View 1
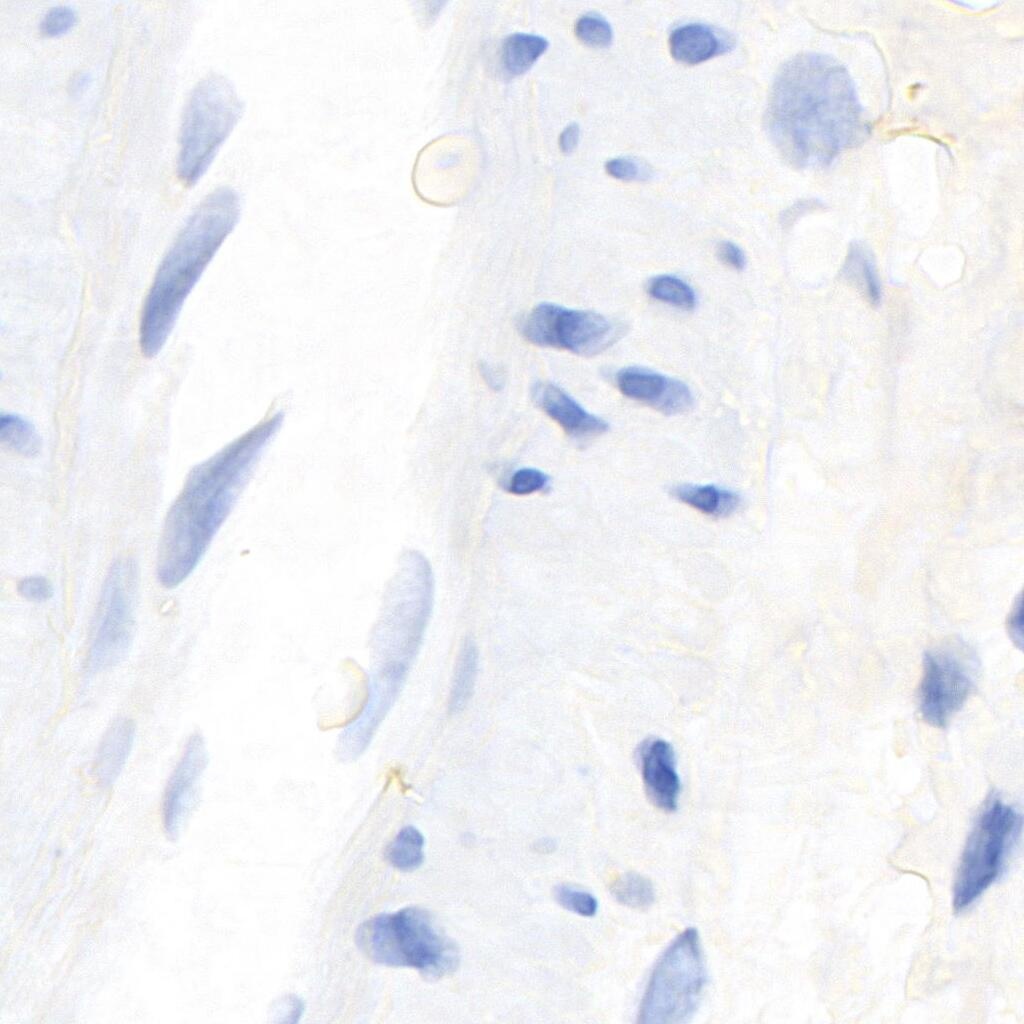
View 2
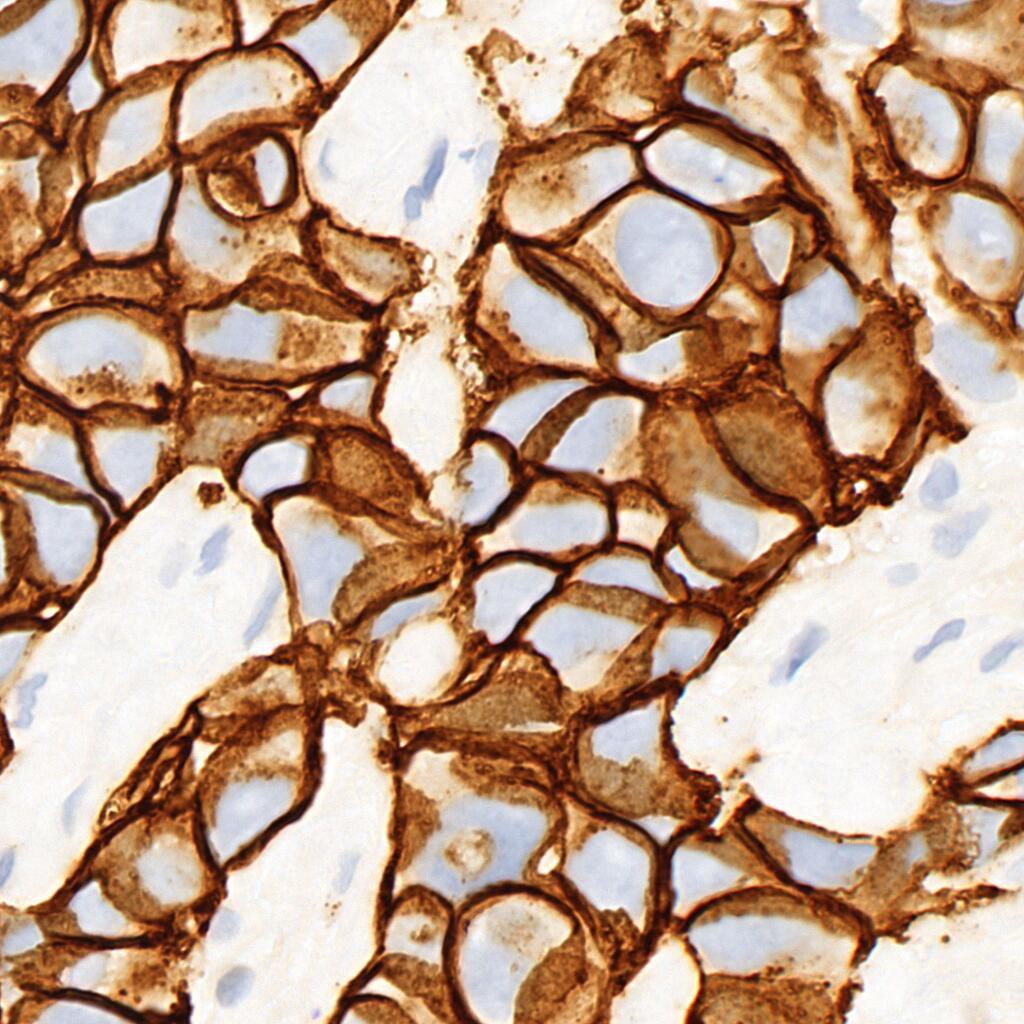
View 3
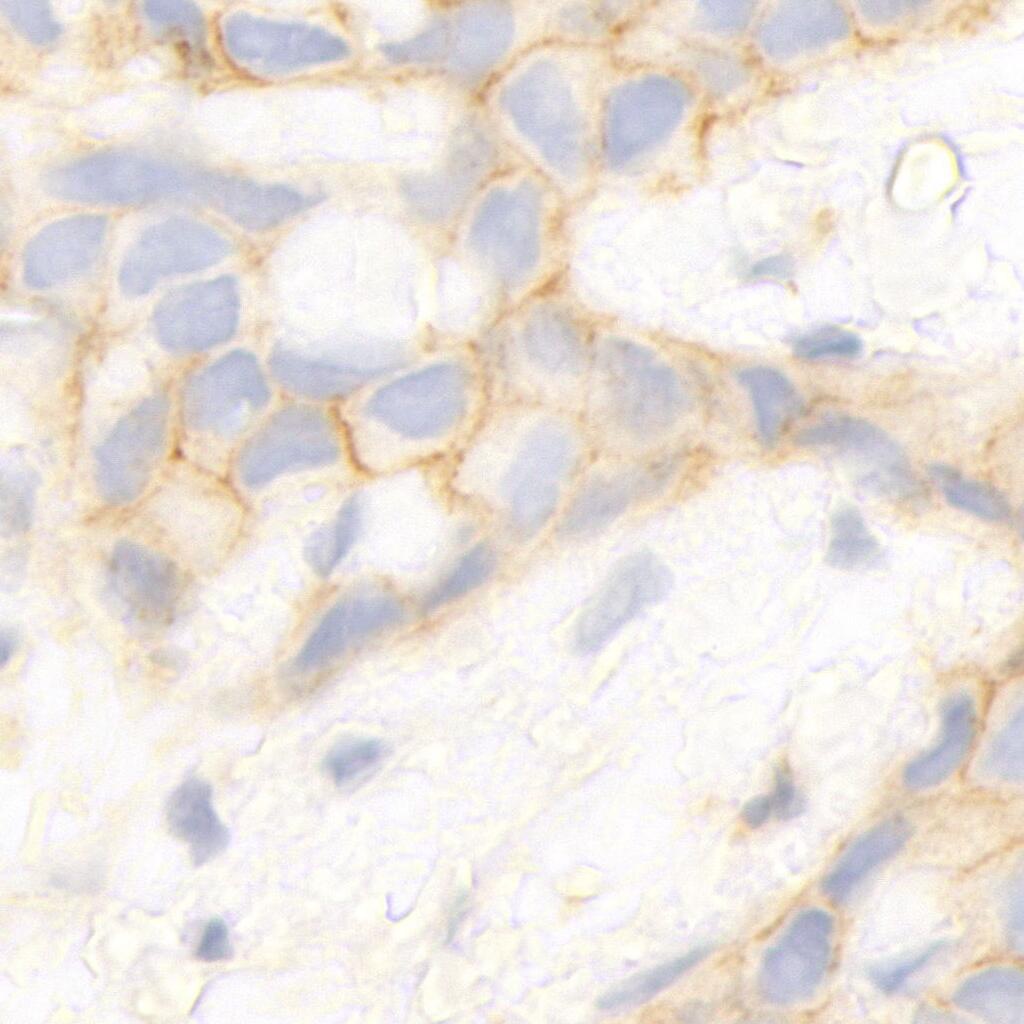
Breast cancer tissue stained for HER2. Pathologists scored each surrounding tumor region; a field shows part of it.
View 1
{"region_her2_ihc_score": "0", "interpretation": "negative"}
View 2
{"region_her2_ihc_score": "3+", "interpretation": "positive"}
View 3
{"region_her2_ihc_score": "1+", "interpretation": "negative"}